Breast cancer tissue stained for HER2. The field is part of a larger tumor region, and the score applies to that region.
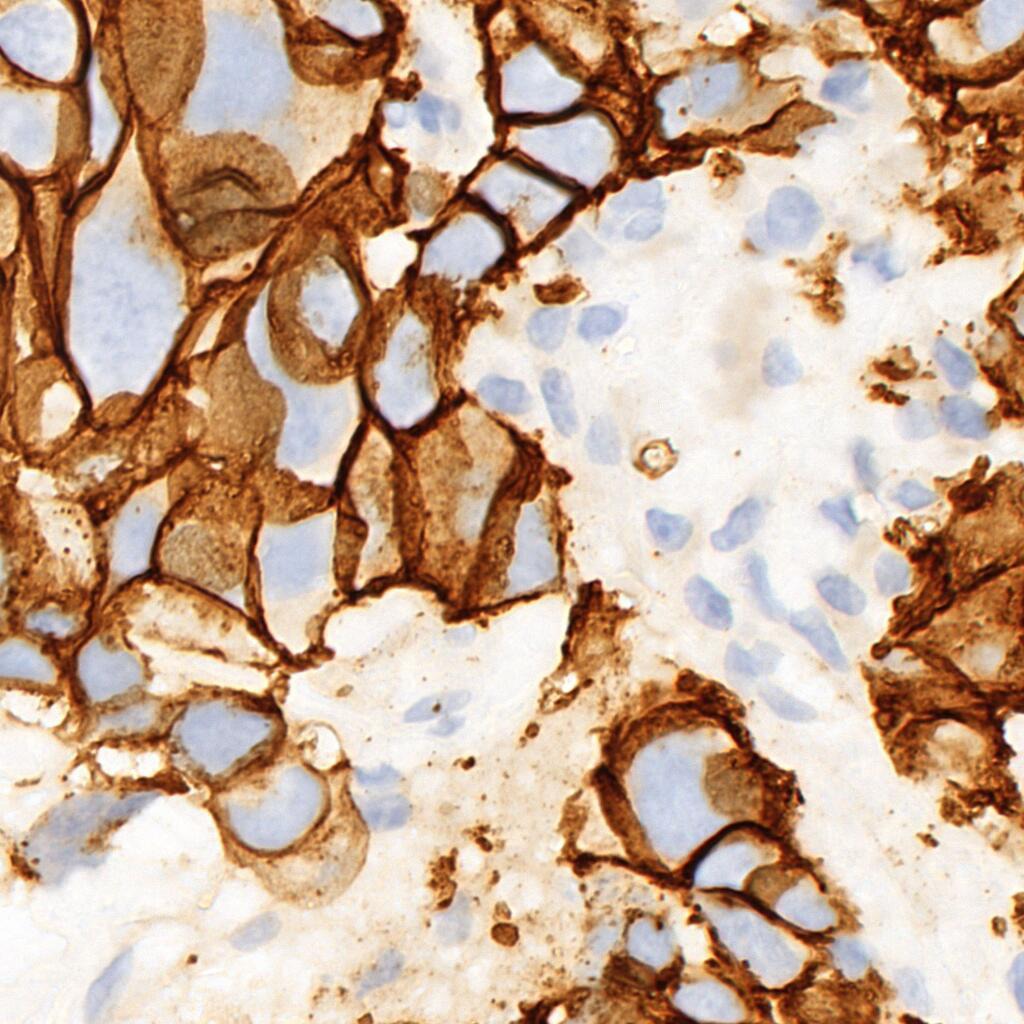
Region's HER2 IHC score: 3+
Interpretation: positive